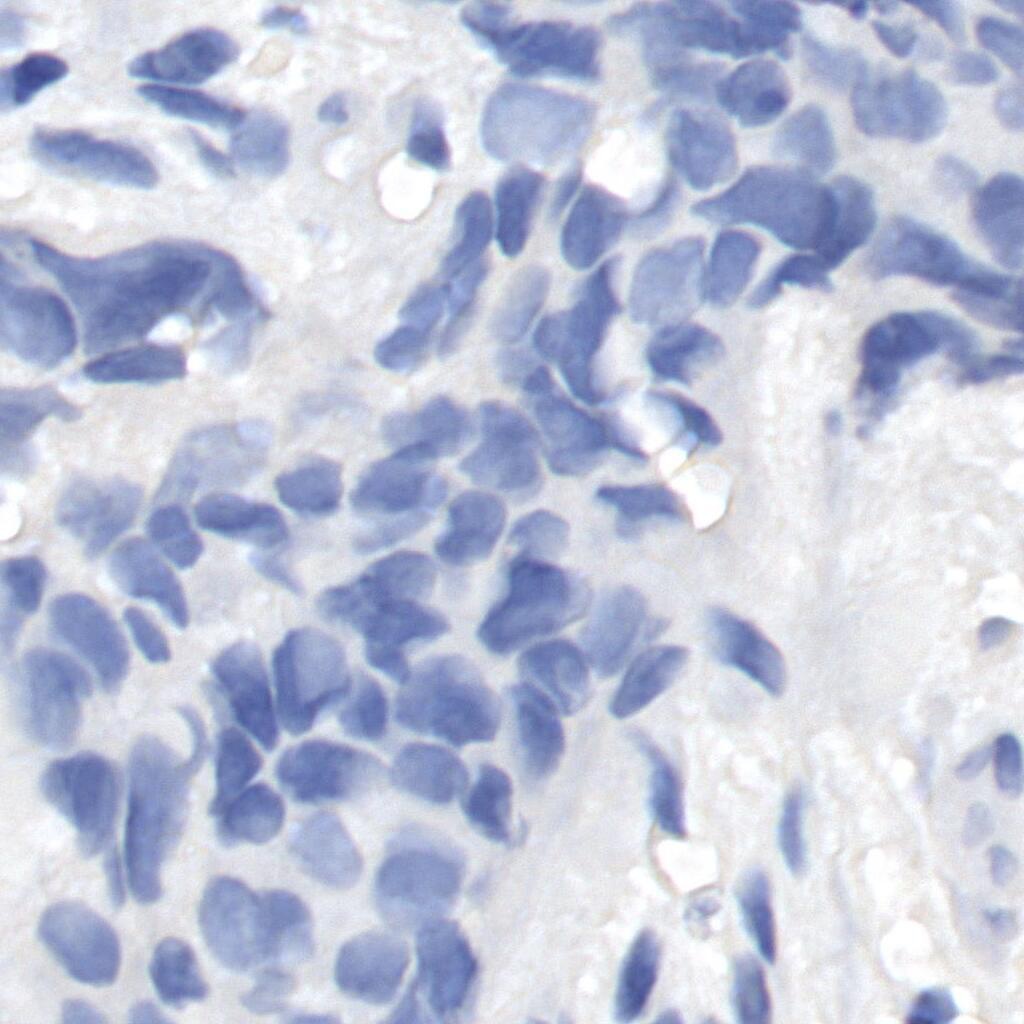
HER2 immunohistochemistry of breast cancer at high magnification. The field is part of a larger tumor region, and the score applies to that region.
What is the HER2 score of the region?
IHC score of the tumor region: 0 (negative).